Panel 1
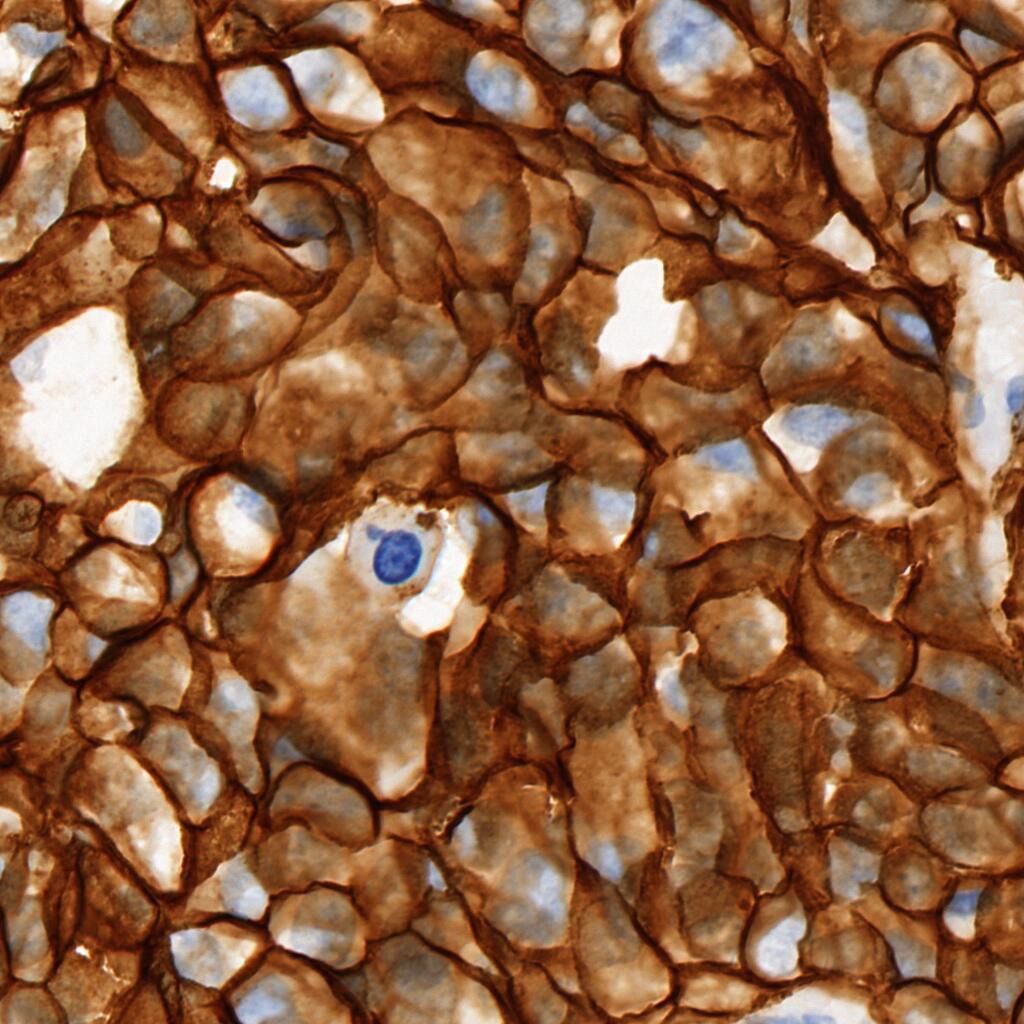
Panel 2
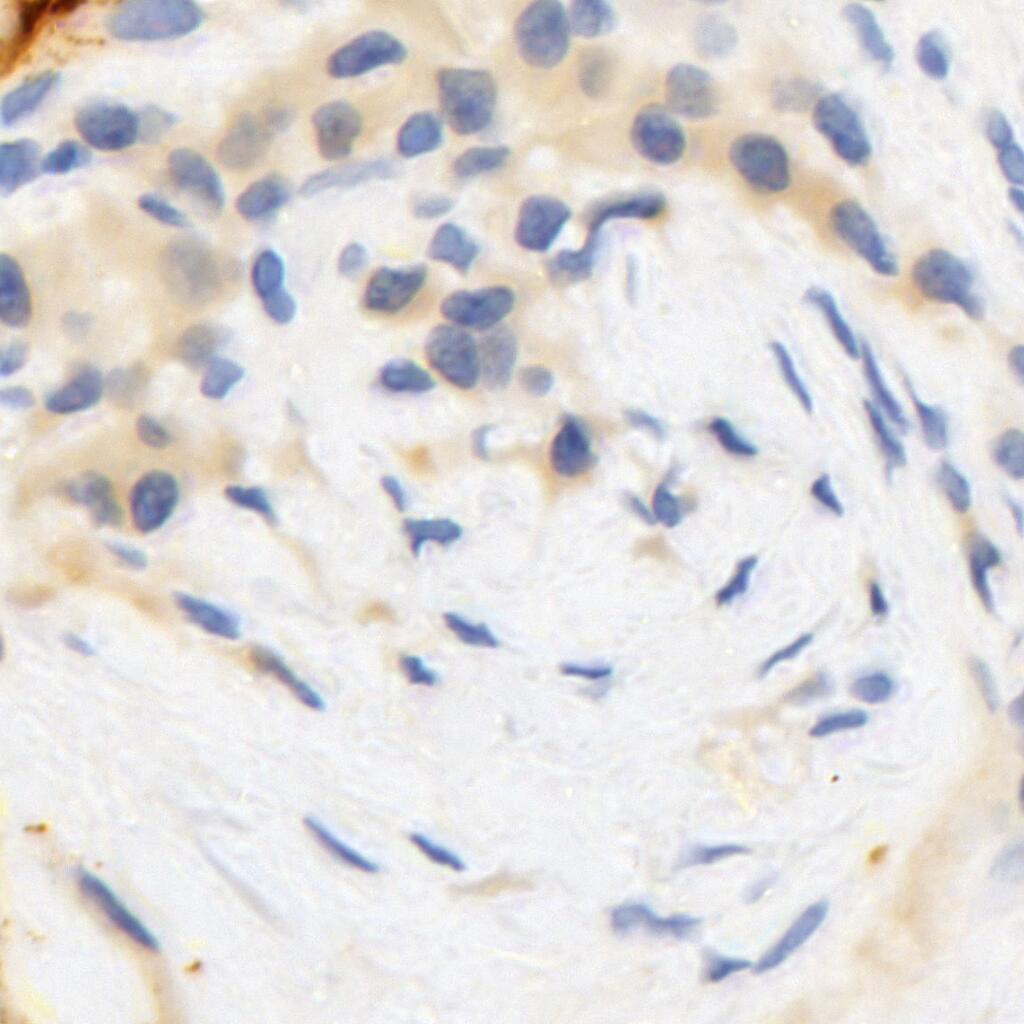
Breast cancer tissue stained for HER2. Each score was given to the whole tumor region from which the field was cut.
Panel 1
{"region_her2_score": "3+", "interpretation": "positive"}
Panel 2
{"region_her2_score": "1+", "interpretation": "negative"}